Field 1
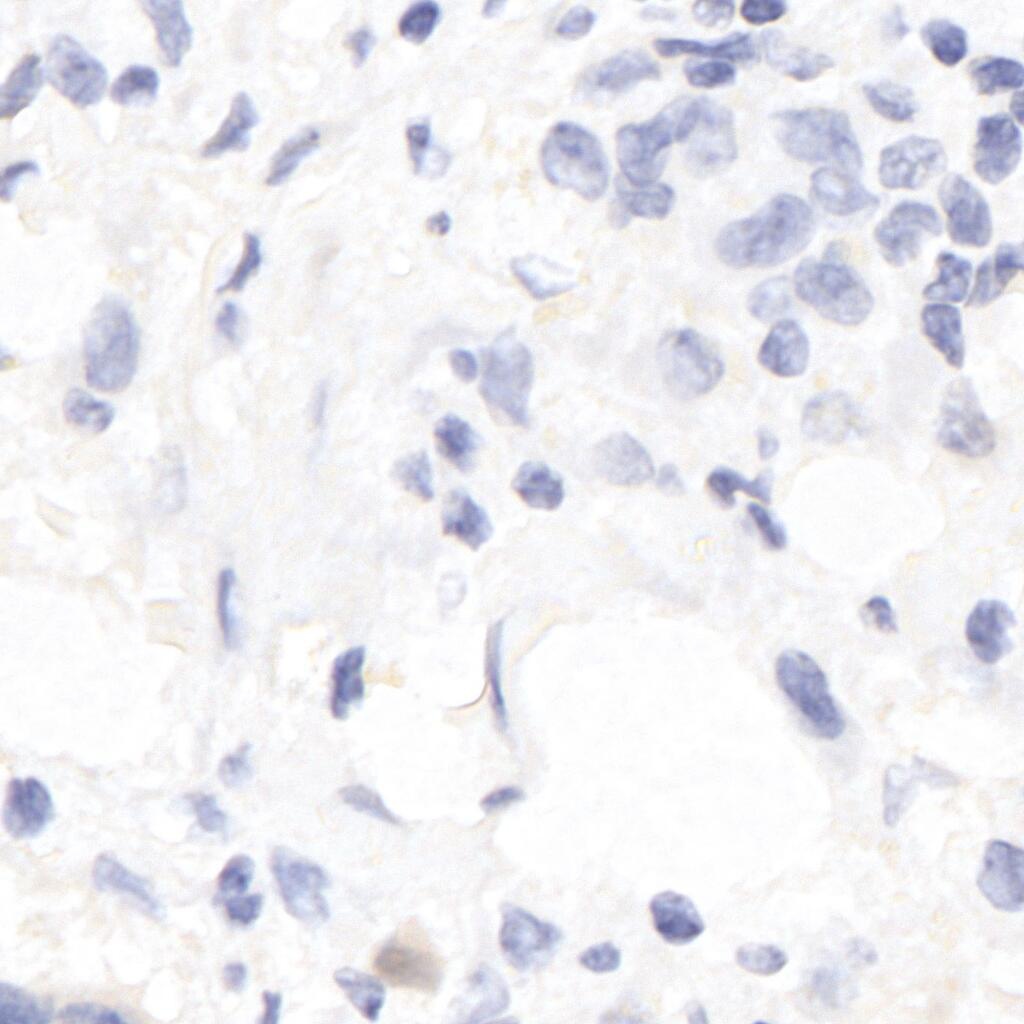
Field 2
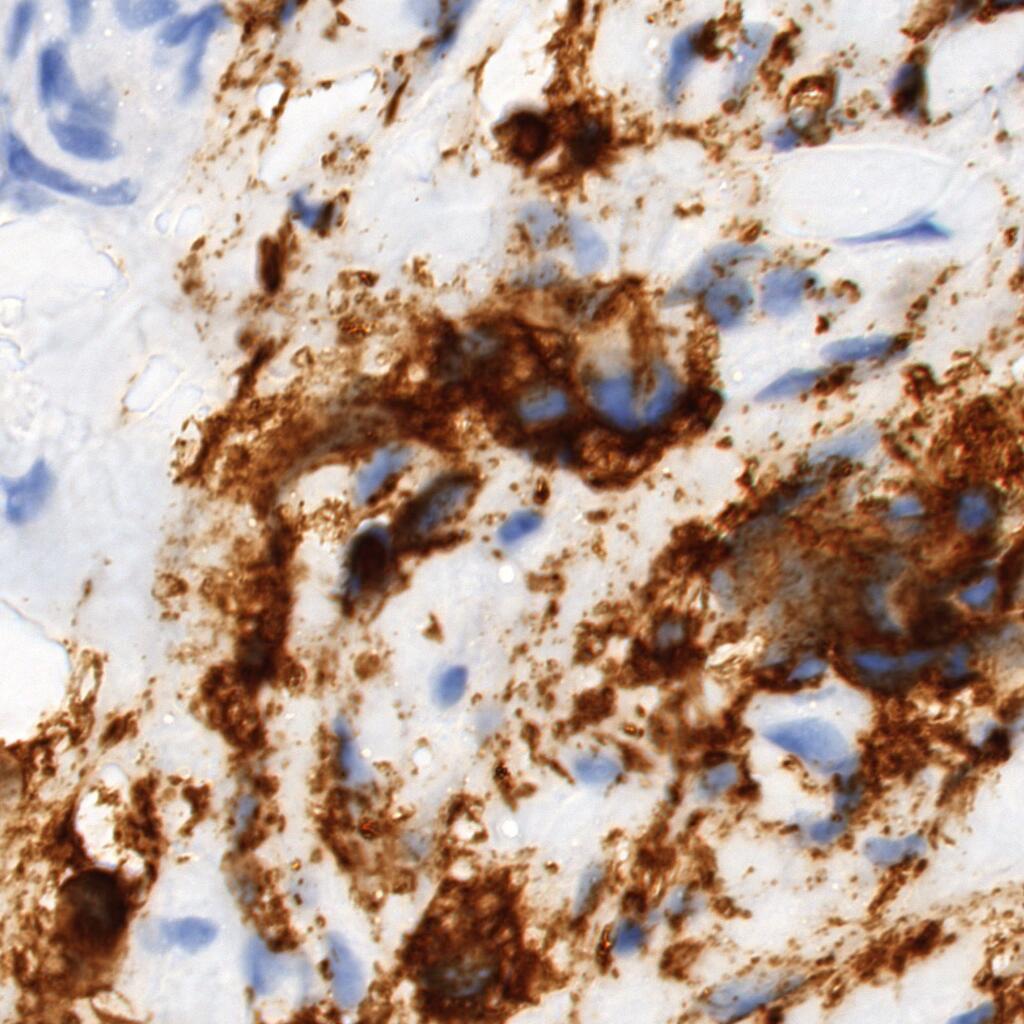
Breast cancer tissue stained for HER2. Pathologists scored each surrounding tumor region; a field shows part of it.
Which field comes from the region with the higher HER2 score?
The region of Field 2 (3+) scores higher than the region of Field 1 (0).
Field 1: negative.
Field 2: positive.